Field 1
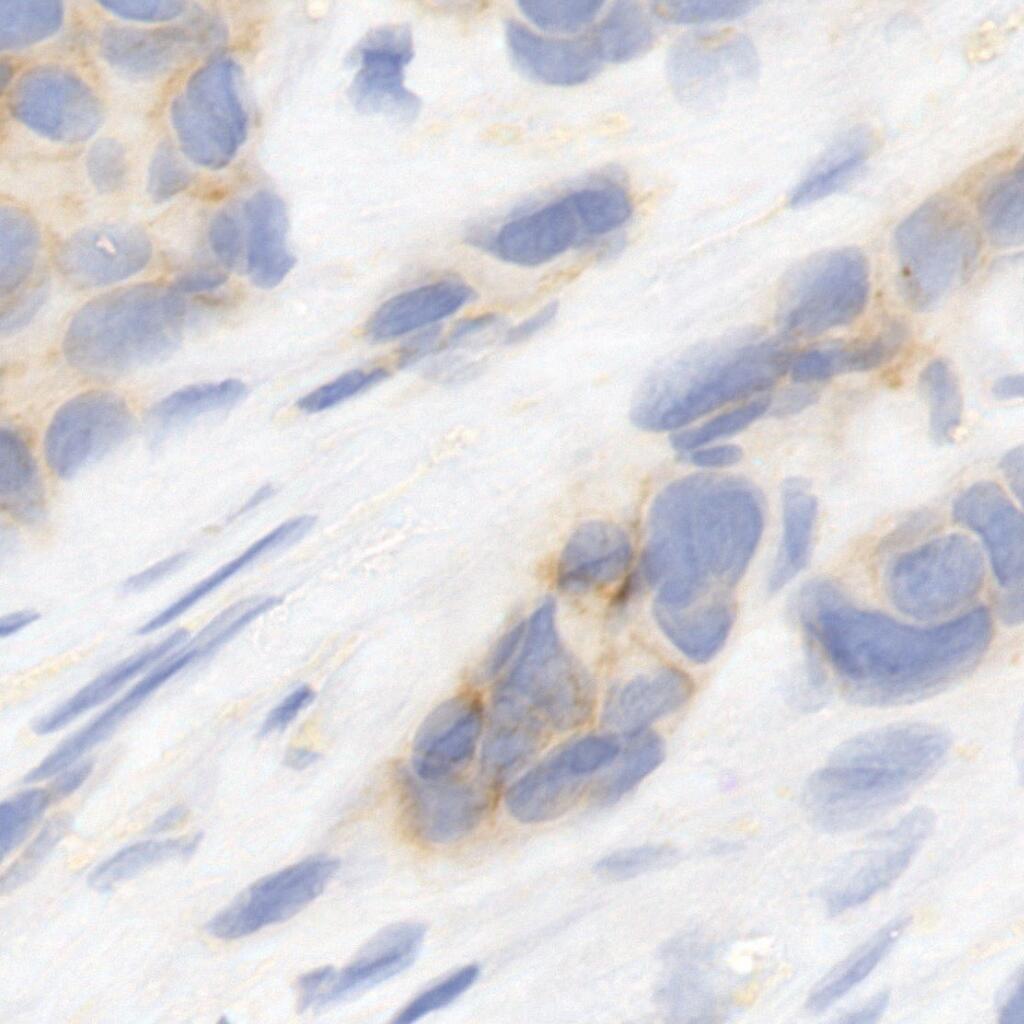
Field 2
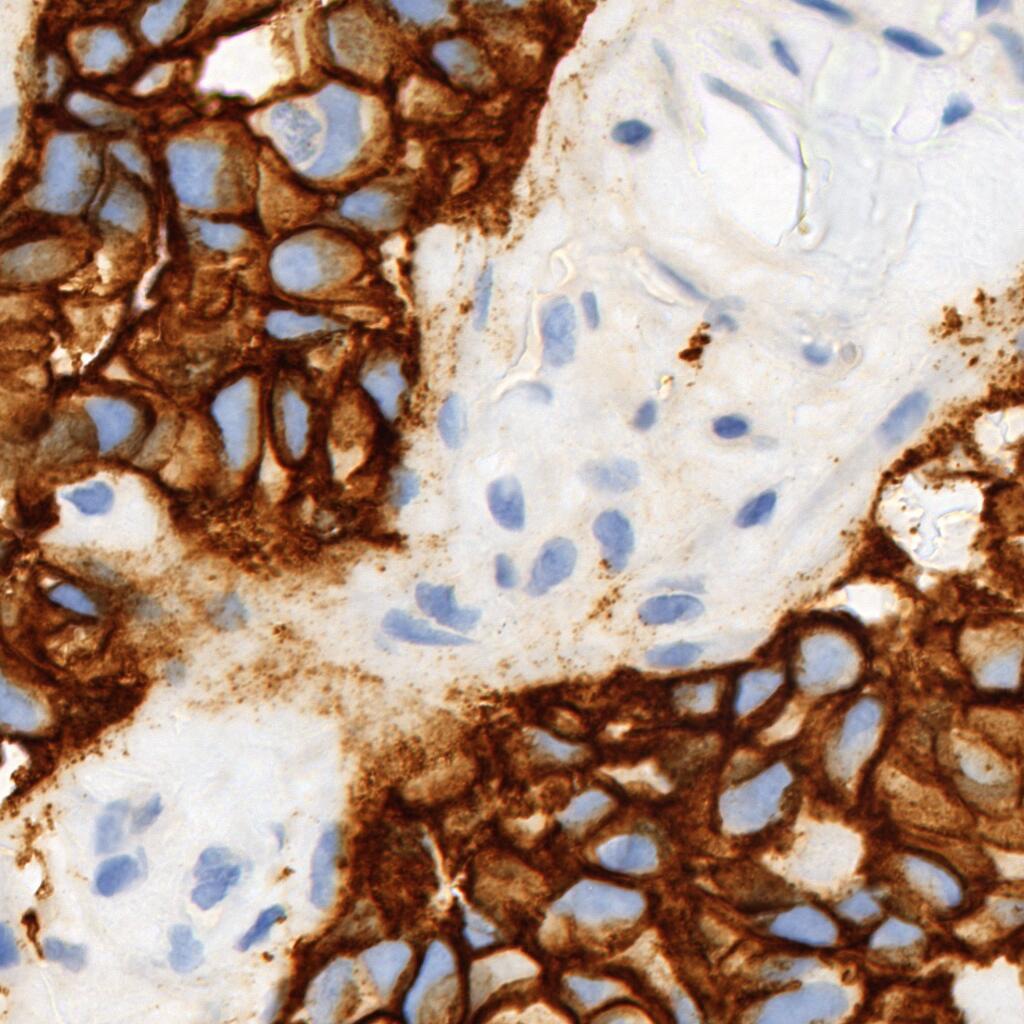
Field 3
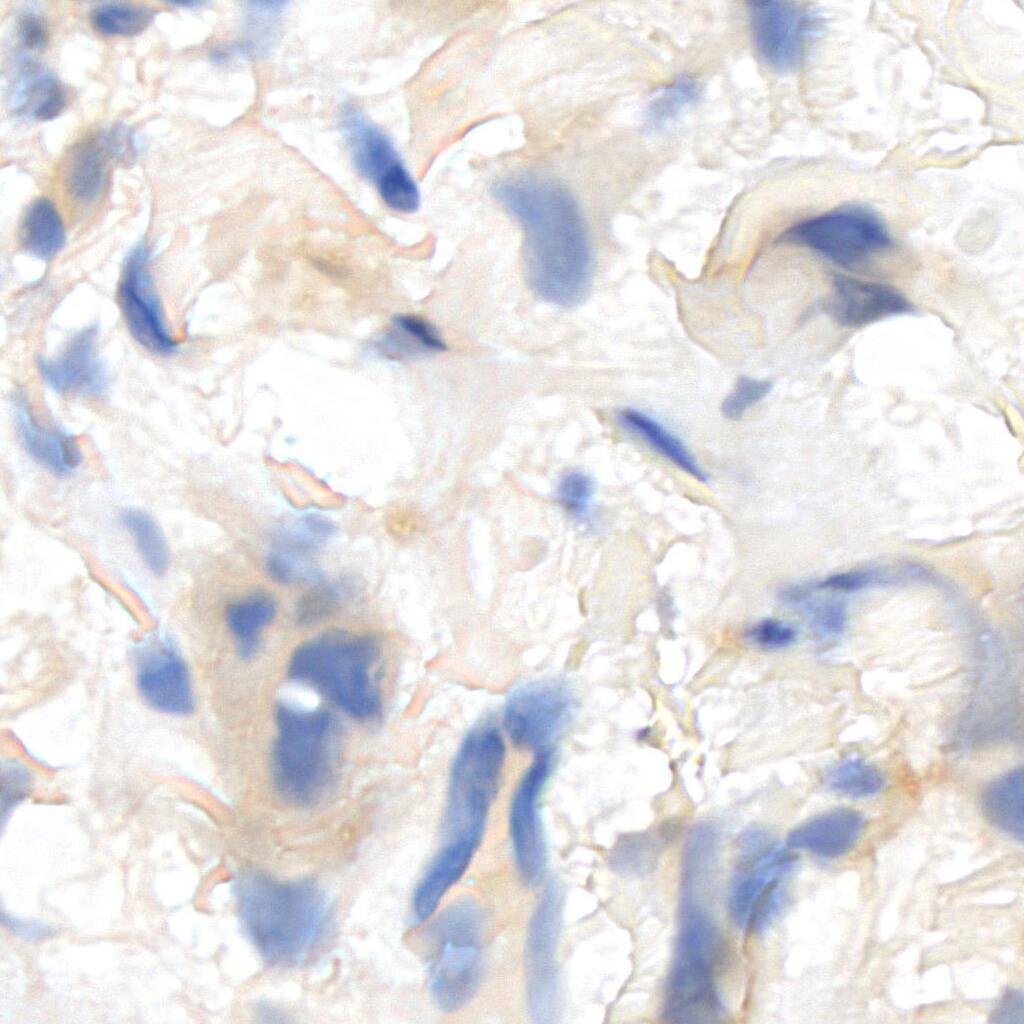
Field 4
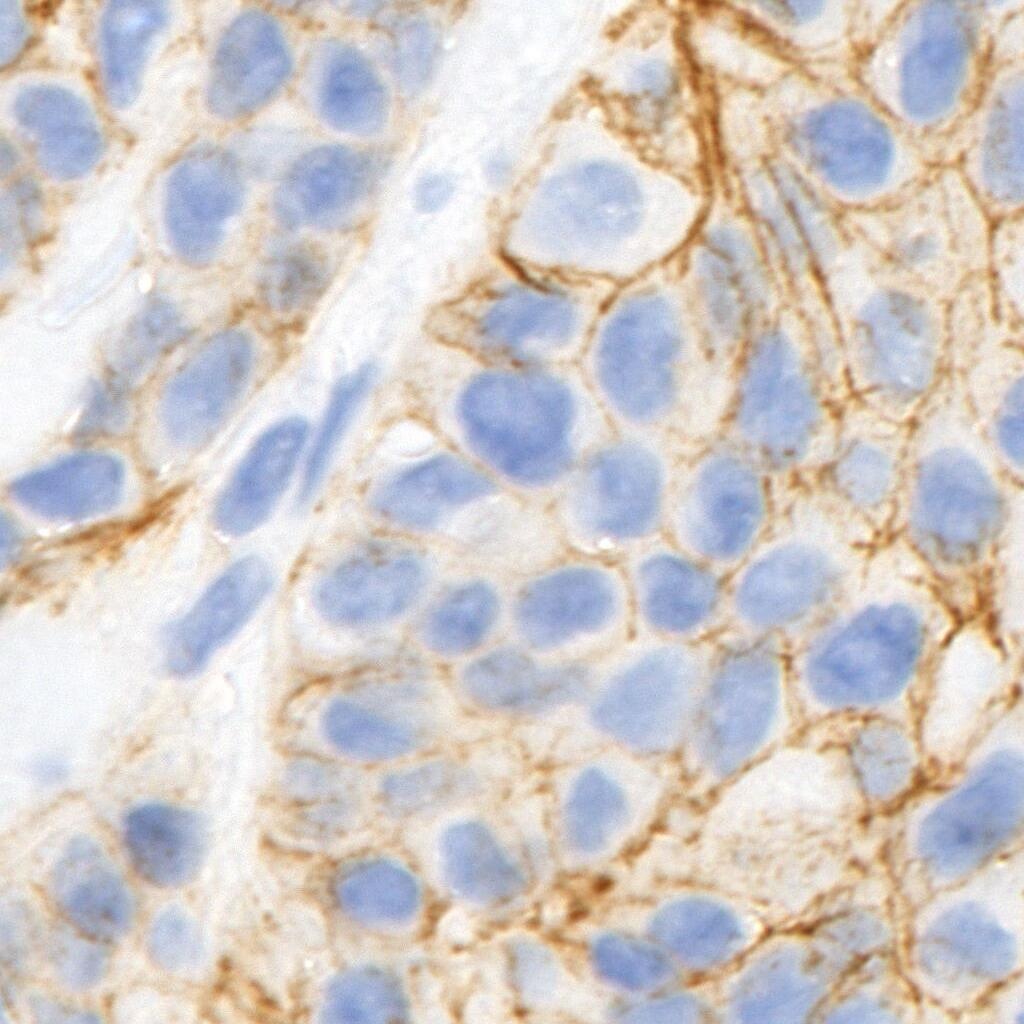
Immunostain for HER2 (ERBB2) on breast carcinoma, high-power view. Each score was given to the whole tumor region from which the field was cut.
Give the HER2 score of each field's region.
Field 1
The region scores 1+, a score defined as faint or weak, incomplete membrane staining. The result is negative.
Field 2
The region is positive for HER2 by immunohistochemistry (score 3+).
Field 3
The region scores 0, which is negative.
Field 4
HER2 score of the region: 2+ (equivocal).